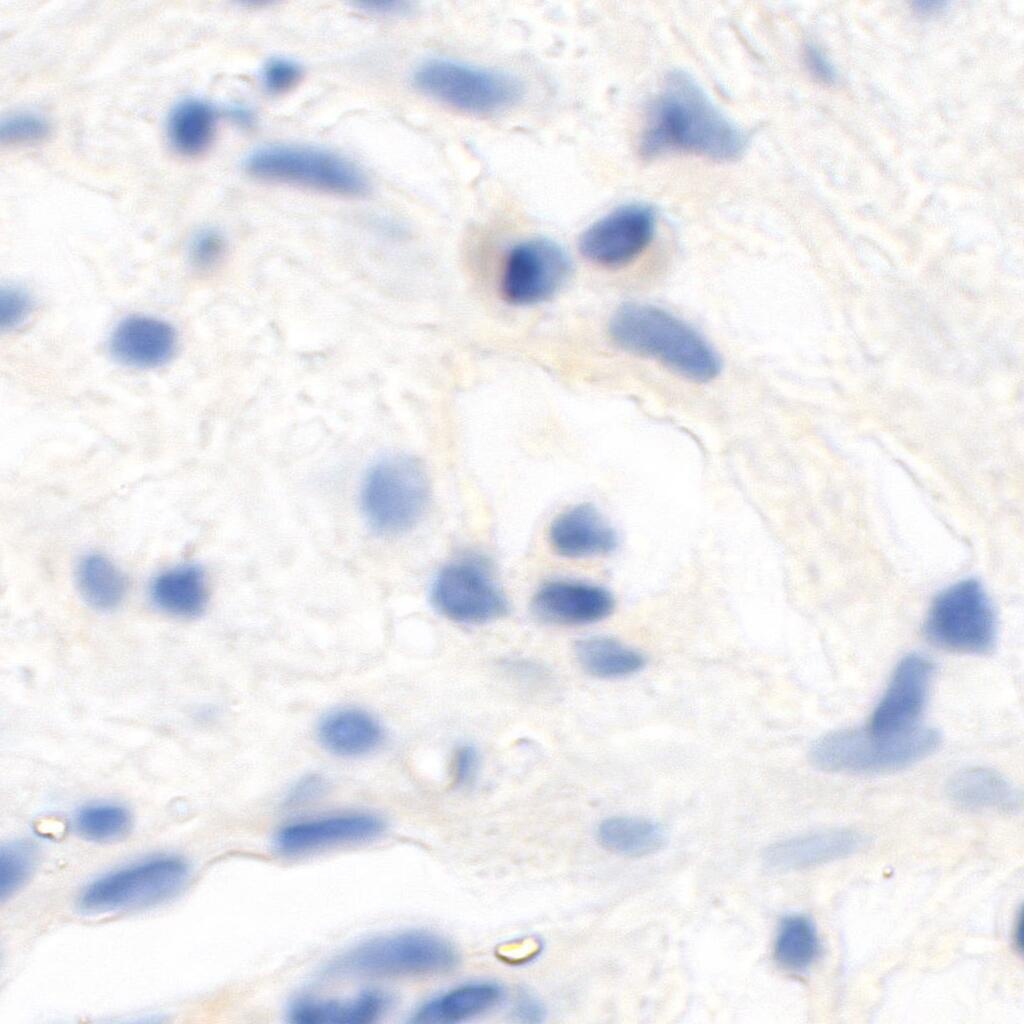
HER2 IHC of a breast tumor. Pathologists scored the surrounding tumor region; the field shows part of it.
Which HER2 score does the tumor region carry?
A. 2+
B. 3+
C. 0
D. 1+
C. 0